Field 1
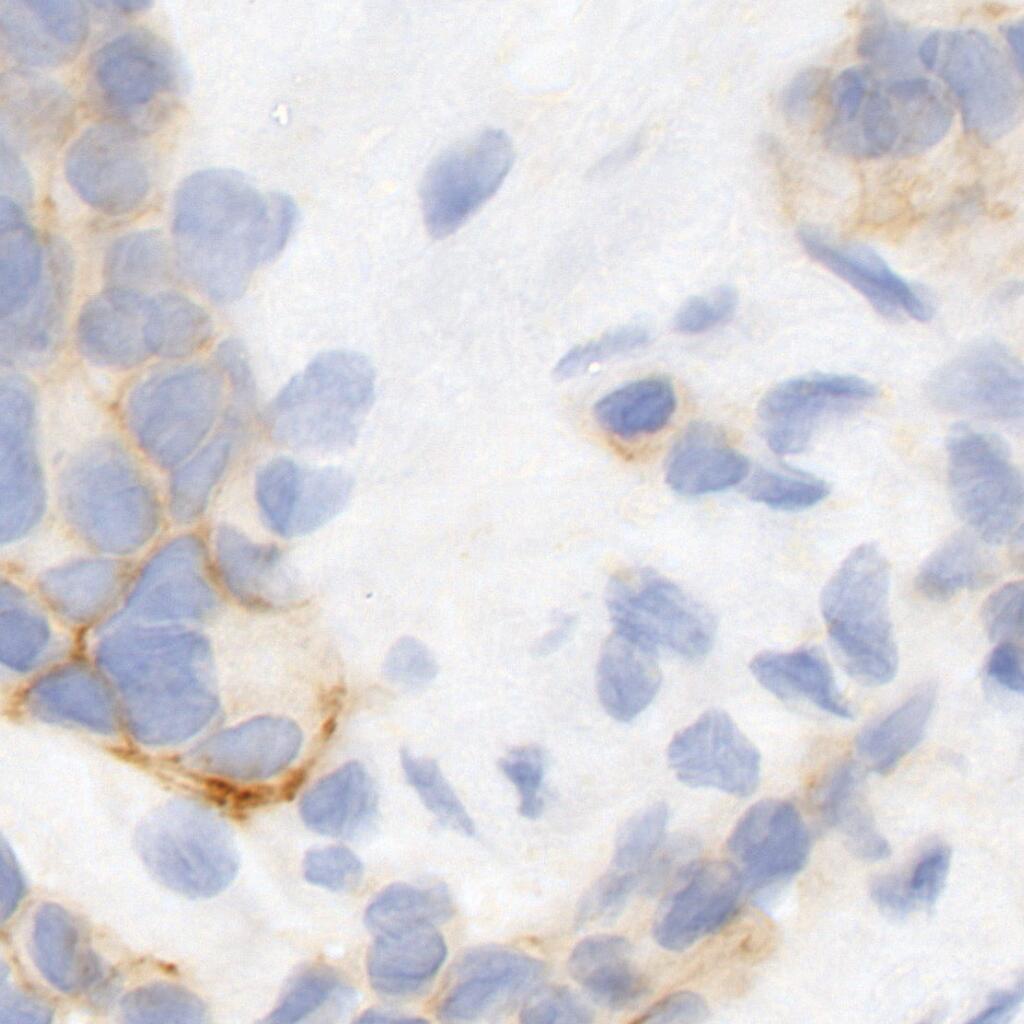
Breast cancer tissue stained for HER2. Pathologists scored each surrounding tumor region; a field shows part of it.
{"region_her2_score": "1+", "interpretation": "negative"}
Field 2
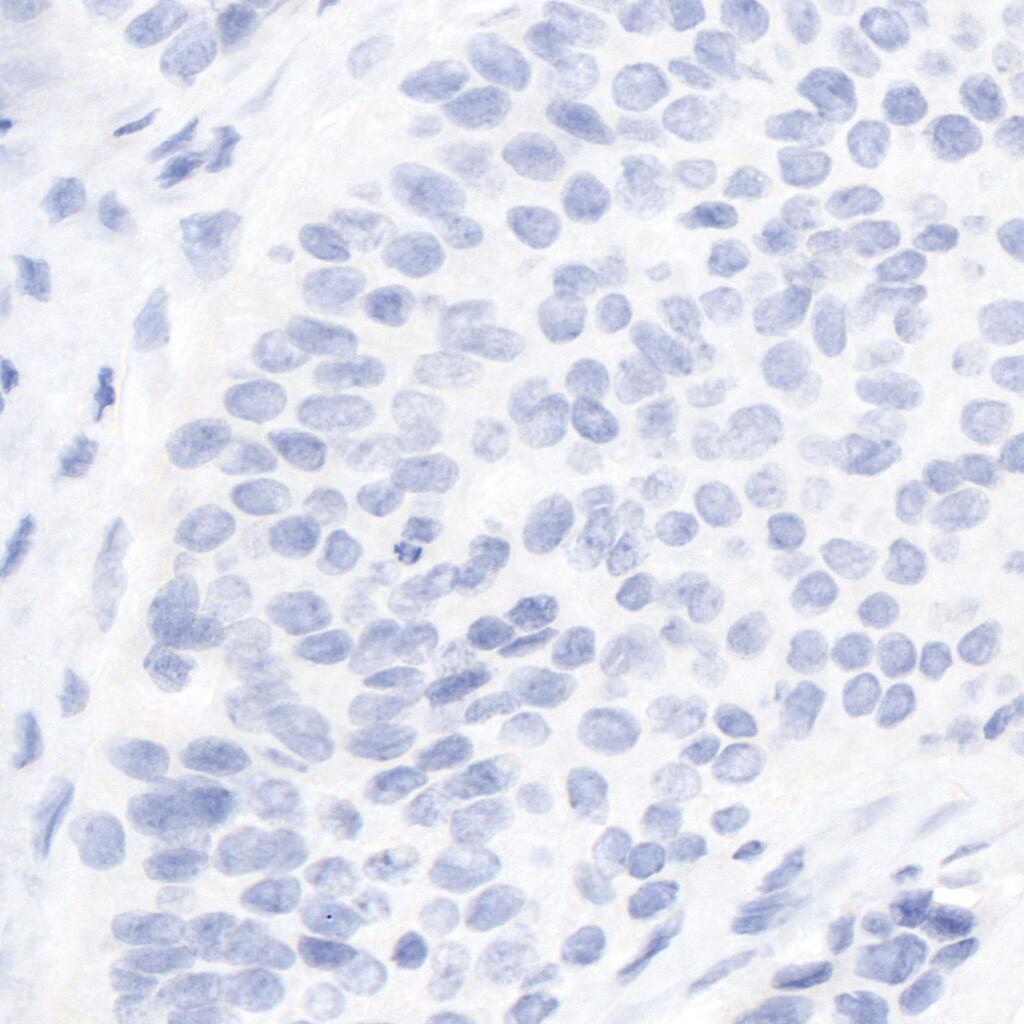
{"region_her2_ihc_score": "0", "interpretation": "negative"}
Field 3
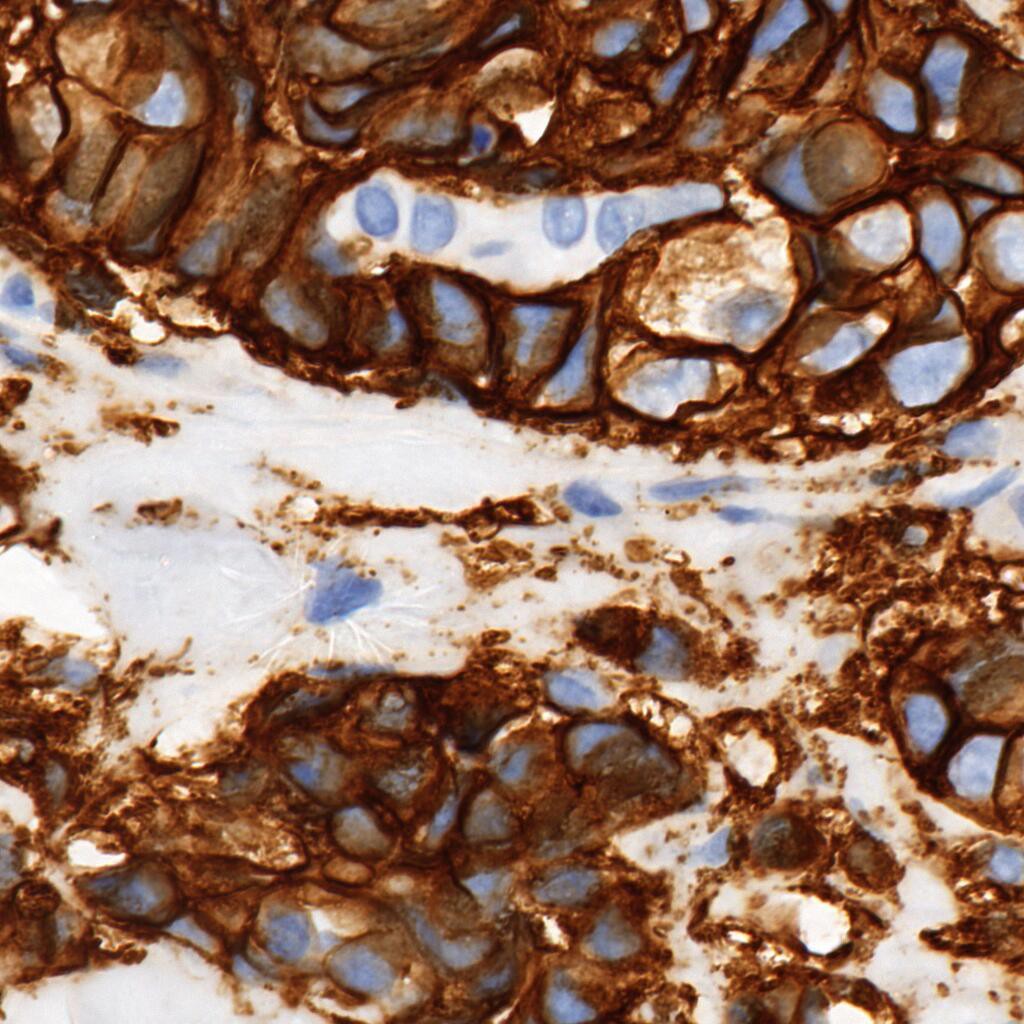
{"region_her2_ihc_score": "3+", "interpretation": "positive"}
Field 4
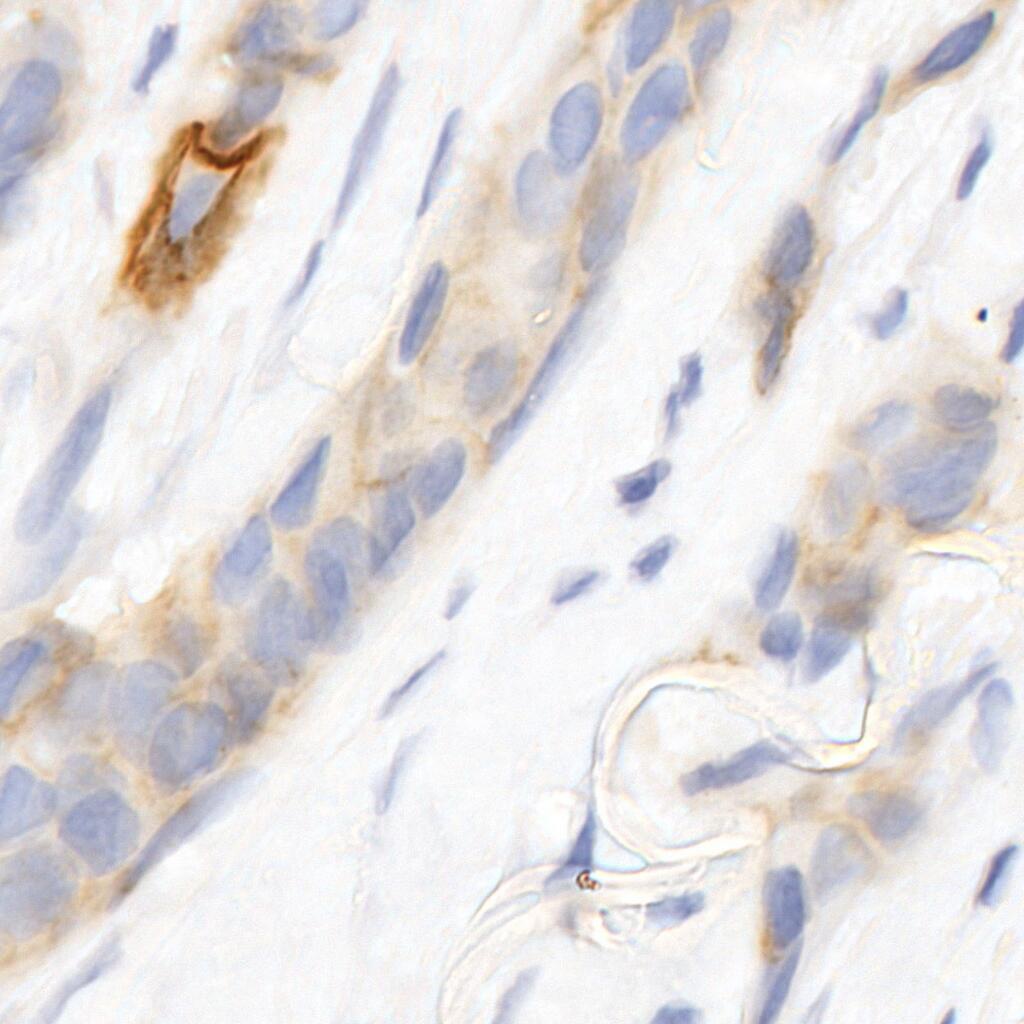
{"region_her2_ihc_score": "1+", "interpretation": "negative"}